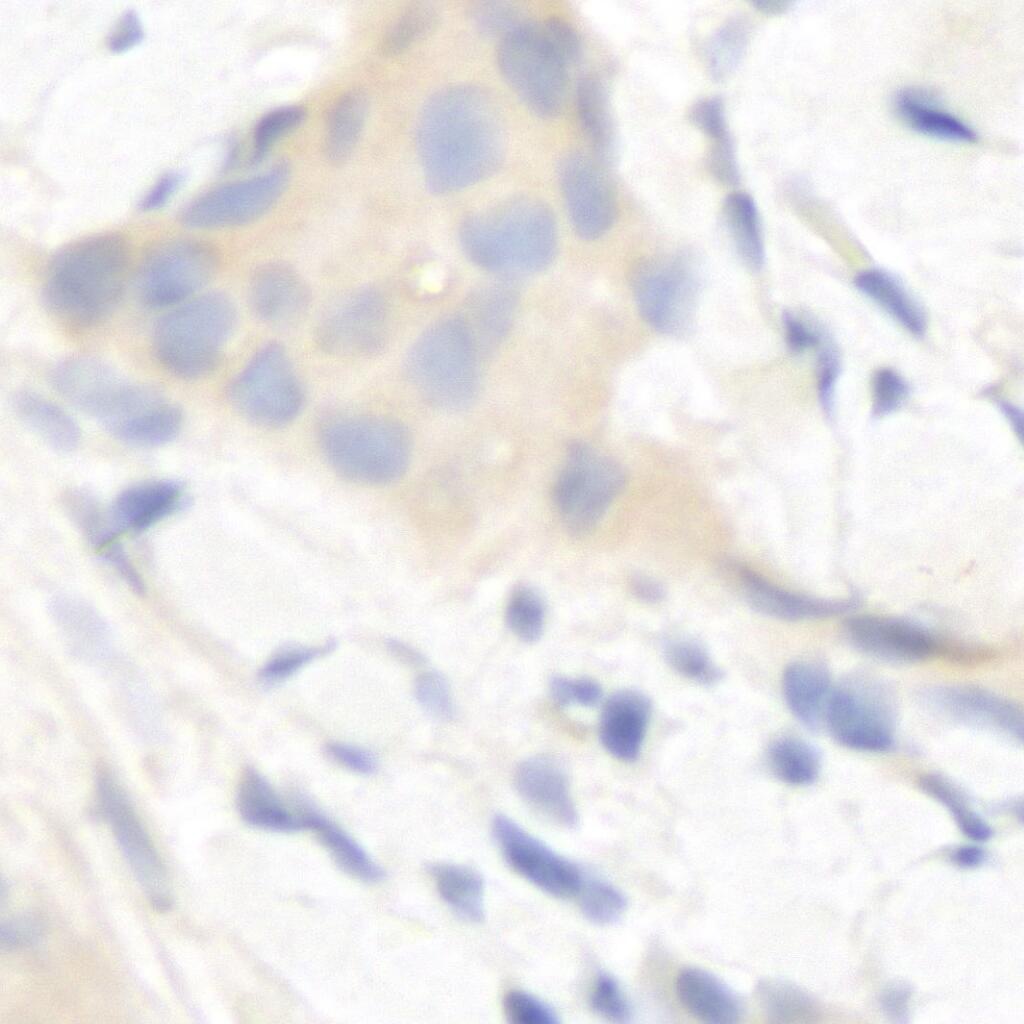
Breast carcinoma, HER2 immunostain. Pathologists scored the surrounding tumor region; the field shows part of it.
The region scores 0, which is negative.